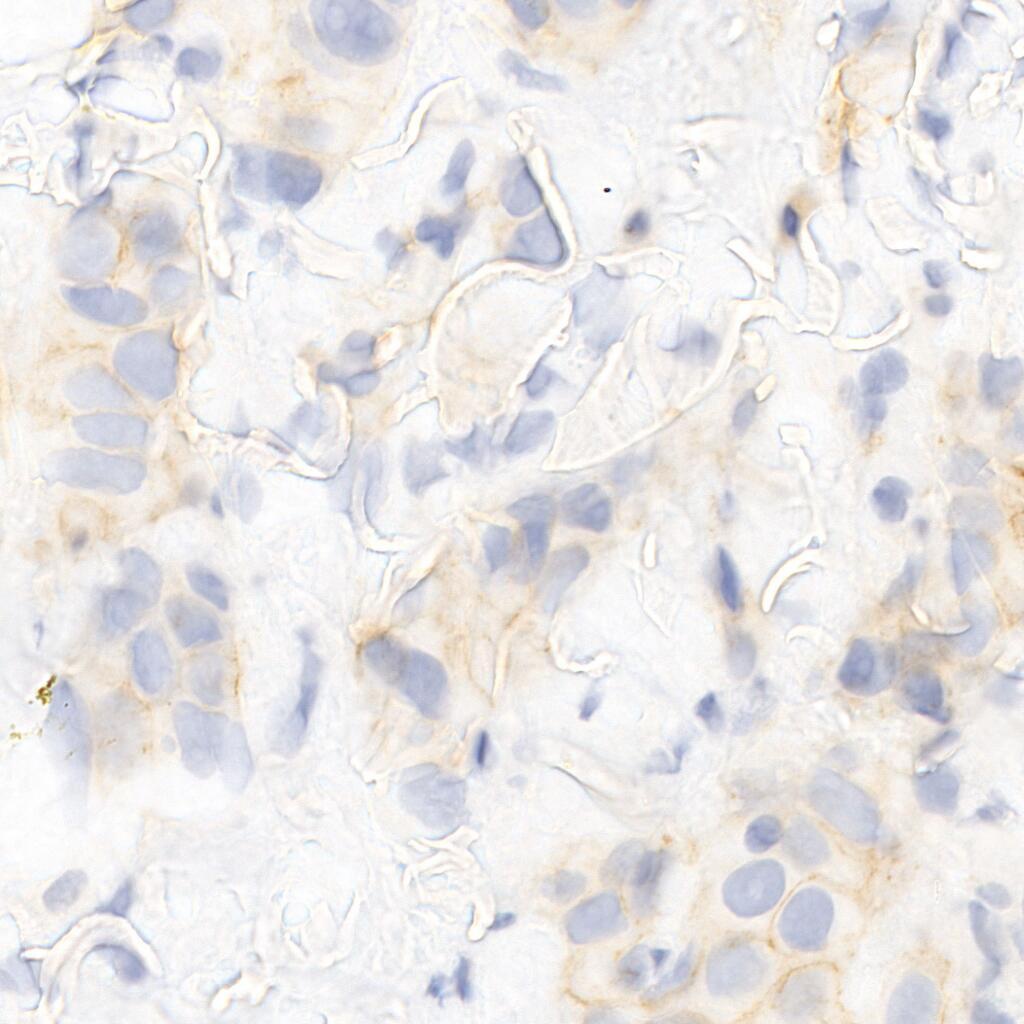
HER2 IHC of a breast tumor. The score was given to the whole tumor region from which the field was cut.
HER2 score of the region: 1+
Interpretation: negative